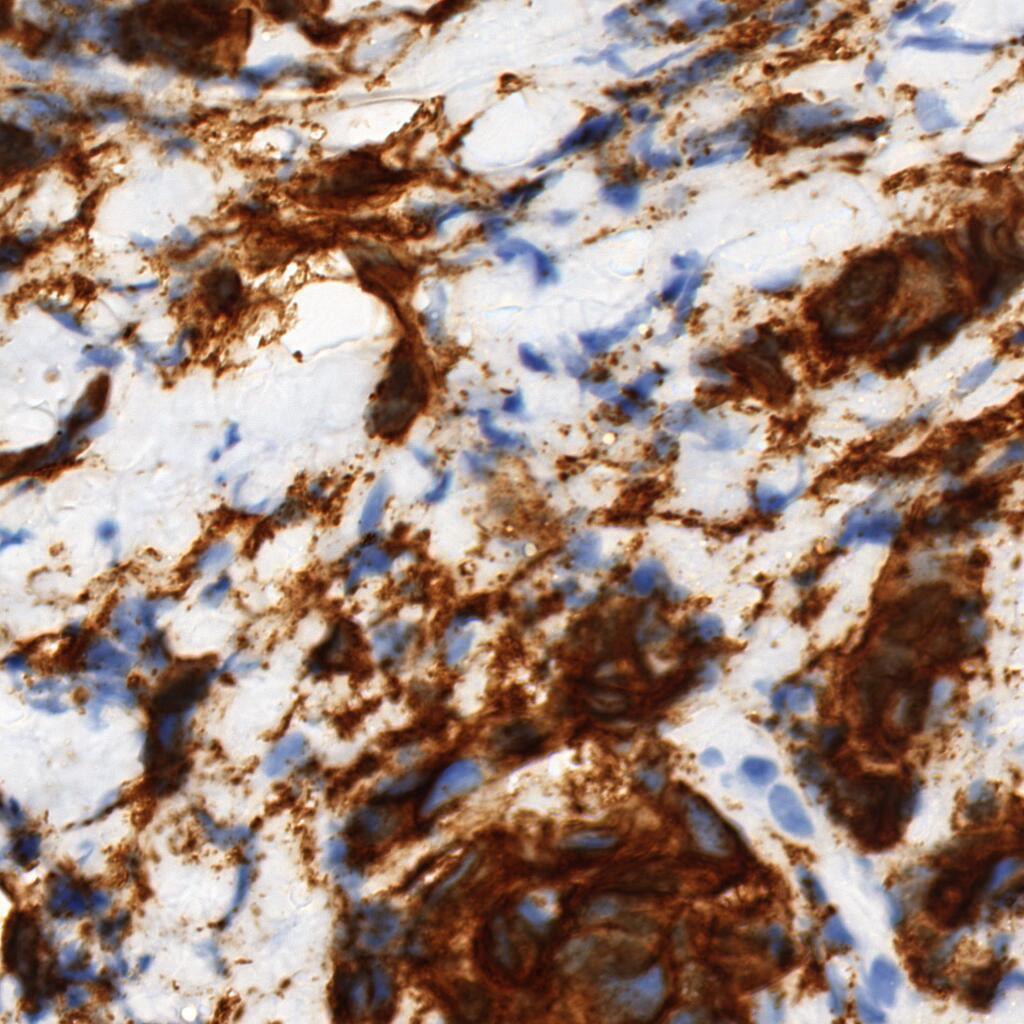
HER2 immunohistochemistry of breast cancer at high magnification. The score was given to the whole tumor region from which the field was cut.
IHC score of the tumor region: 3+
Interpretation: positive